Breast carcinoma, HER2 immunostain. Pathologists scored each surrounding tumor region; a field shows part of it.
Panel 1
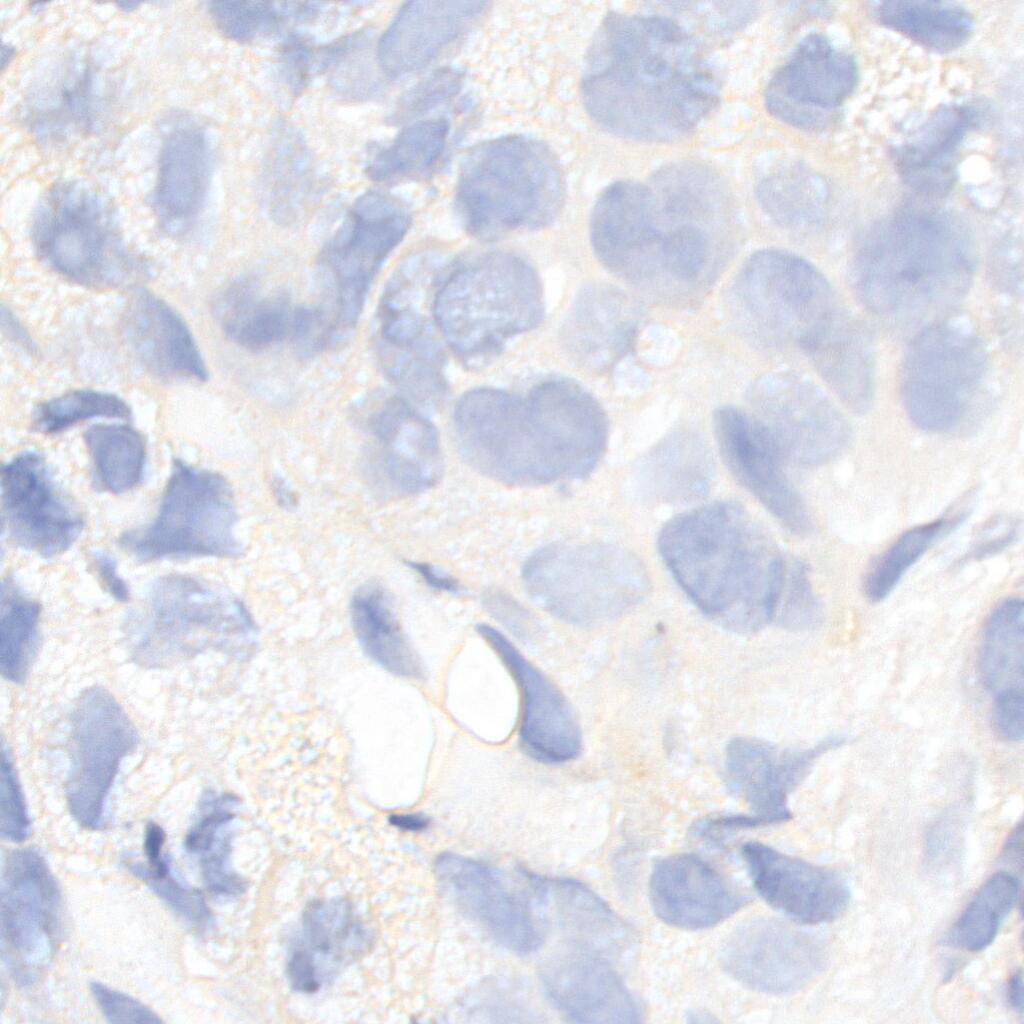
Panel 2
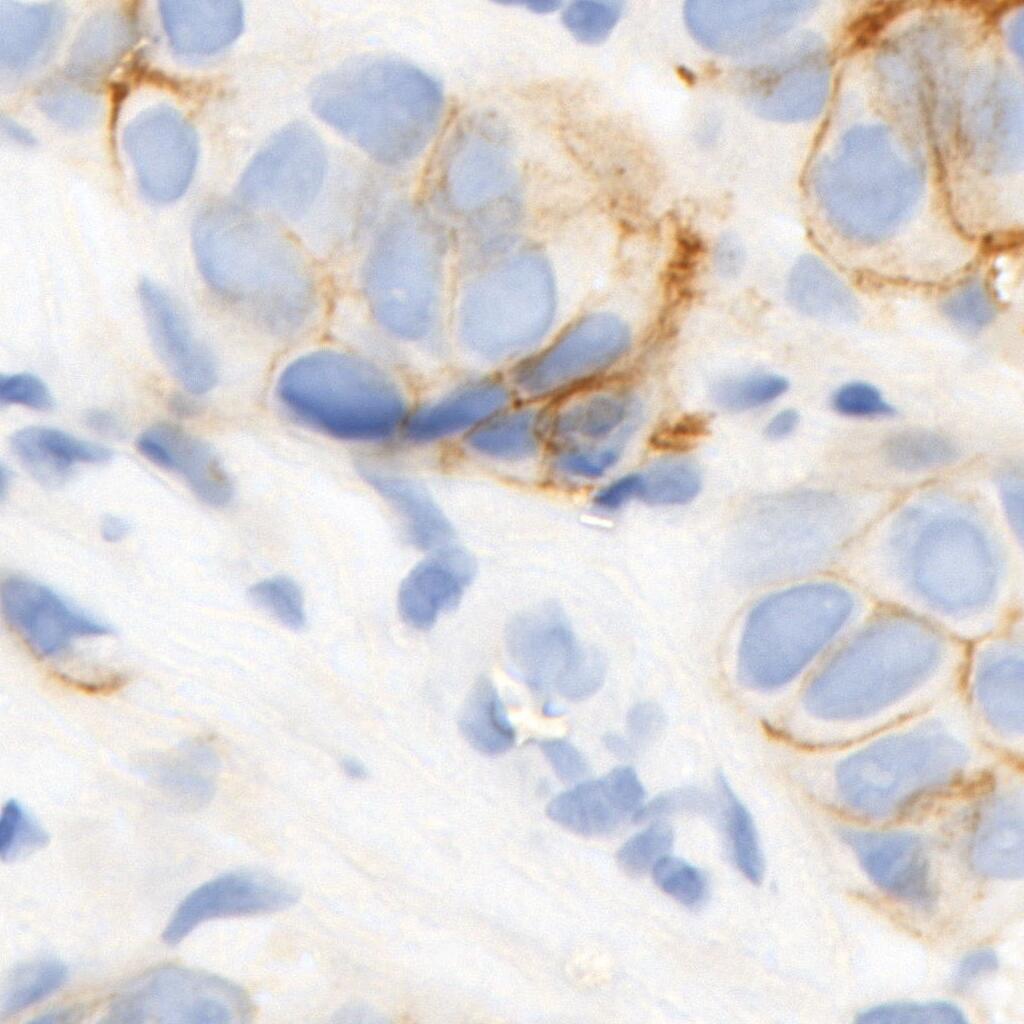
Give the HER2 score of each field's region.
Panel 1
The region is negative for HER2 by immunohistochemistry (score 0).
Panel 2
The region is negative for HER2 by immunohistochemistry (score 1+).